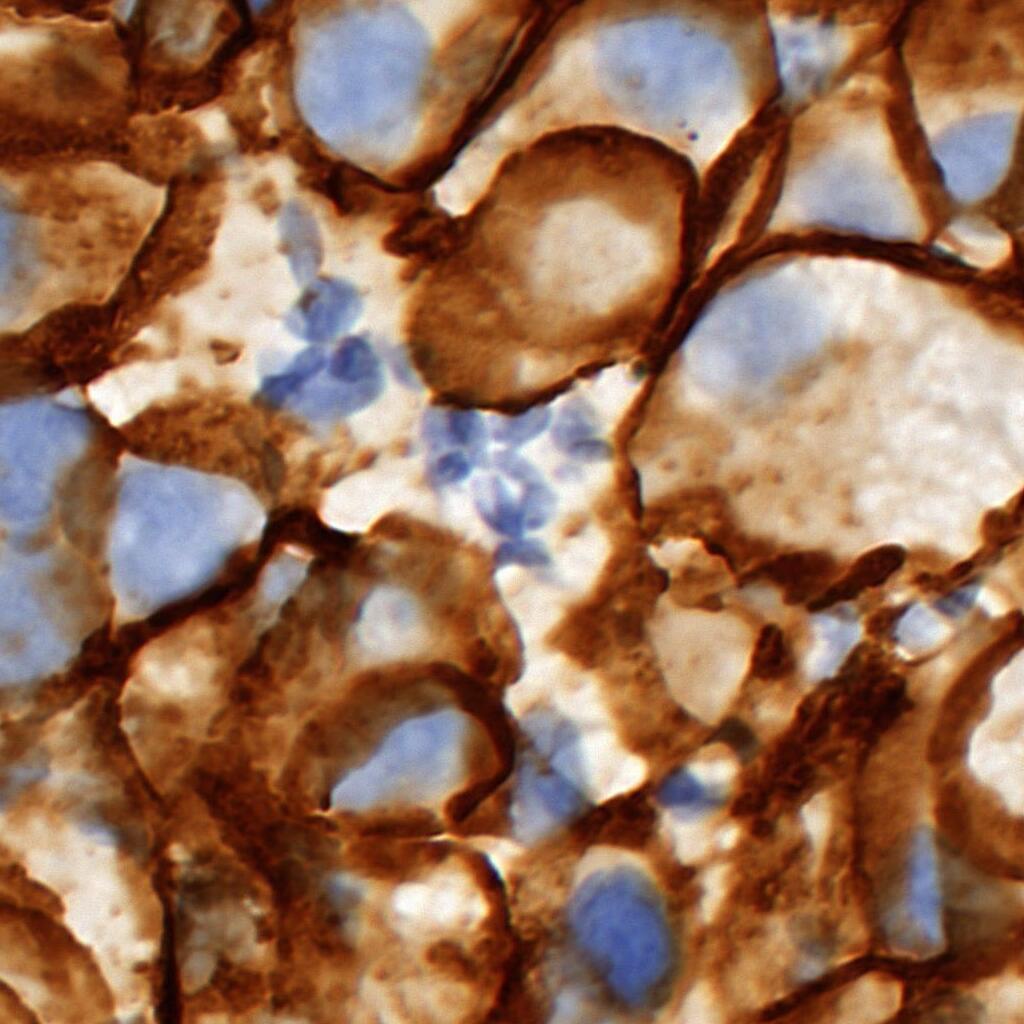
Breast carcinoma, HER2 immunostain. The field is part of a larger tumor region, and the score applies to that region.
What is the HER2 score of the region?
Region's HER2 IHC score: 3+, positive. This score means intense, complete circumferential membrane staining in over 10% of tumor cells.